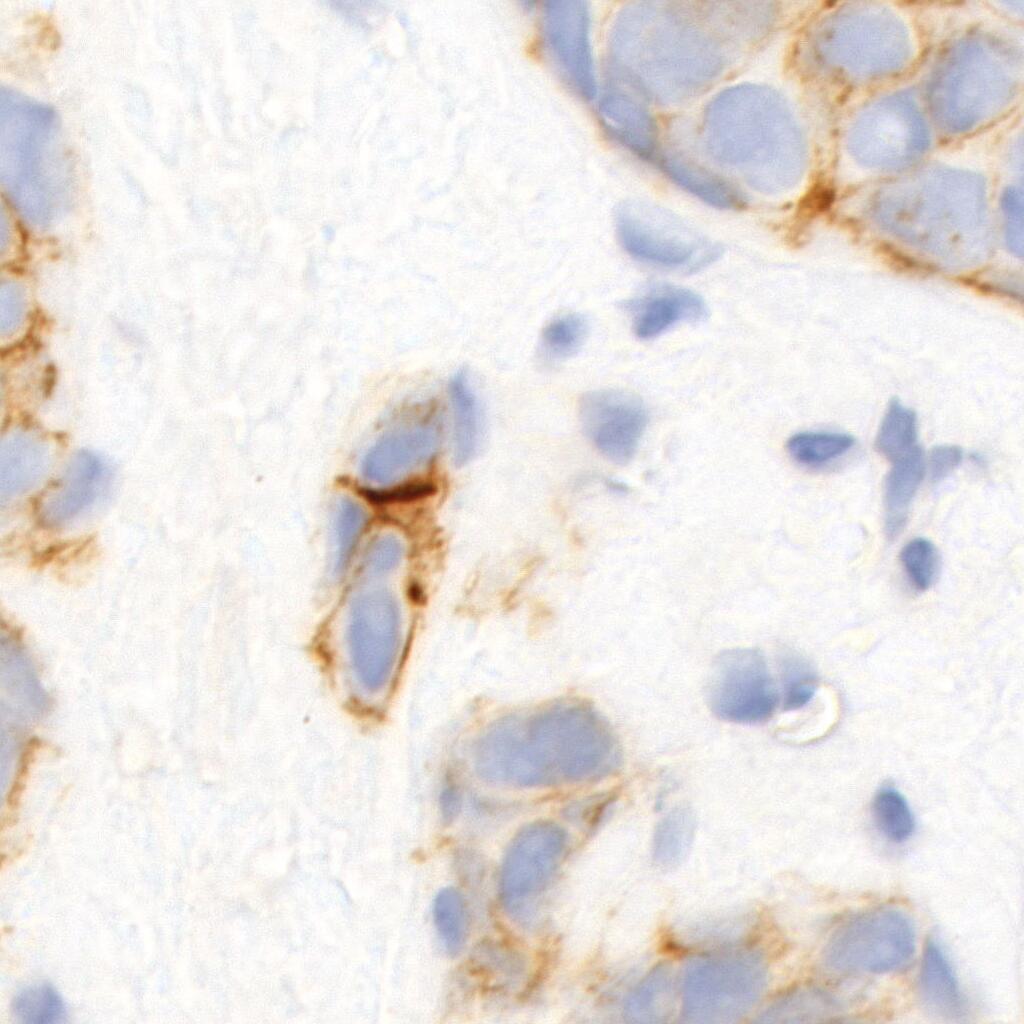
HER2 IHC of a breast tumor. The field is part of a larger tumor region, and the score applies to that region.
The region scores 1+, which is negative.